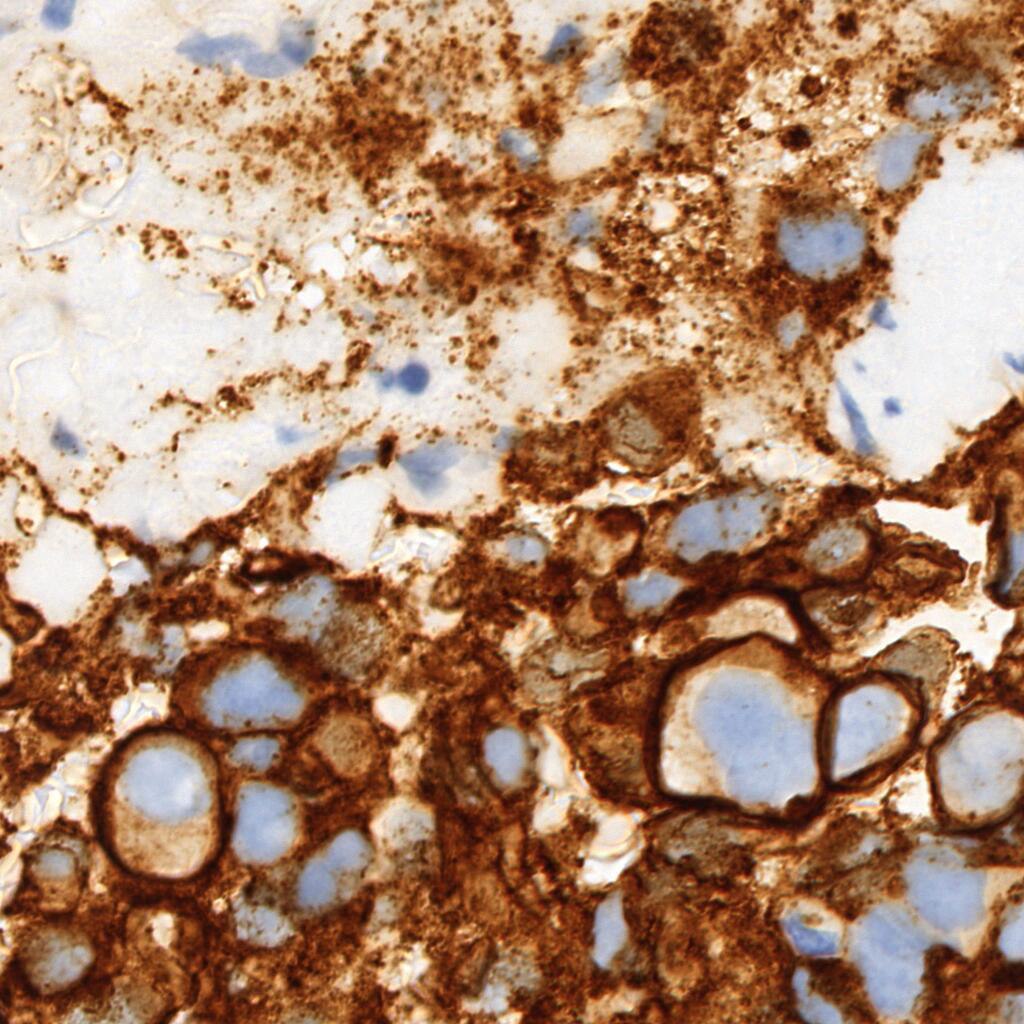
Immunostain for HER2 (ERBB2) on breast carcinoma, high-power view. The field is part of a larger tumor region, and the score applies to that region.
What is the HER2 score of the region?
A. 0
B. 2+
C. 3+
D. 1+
C. 3+